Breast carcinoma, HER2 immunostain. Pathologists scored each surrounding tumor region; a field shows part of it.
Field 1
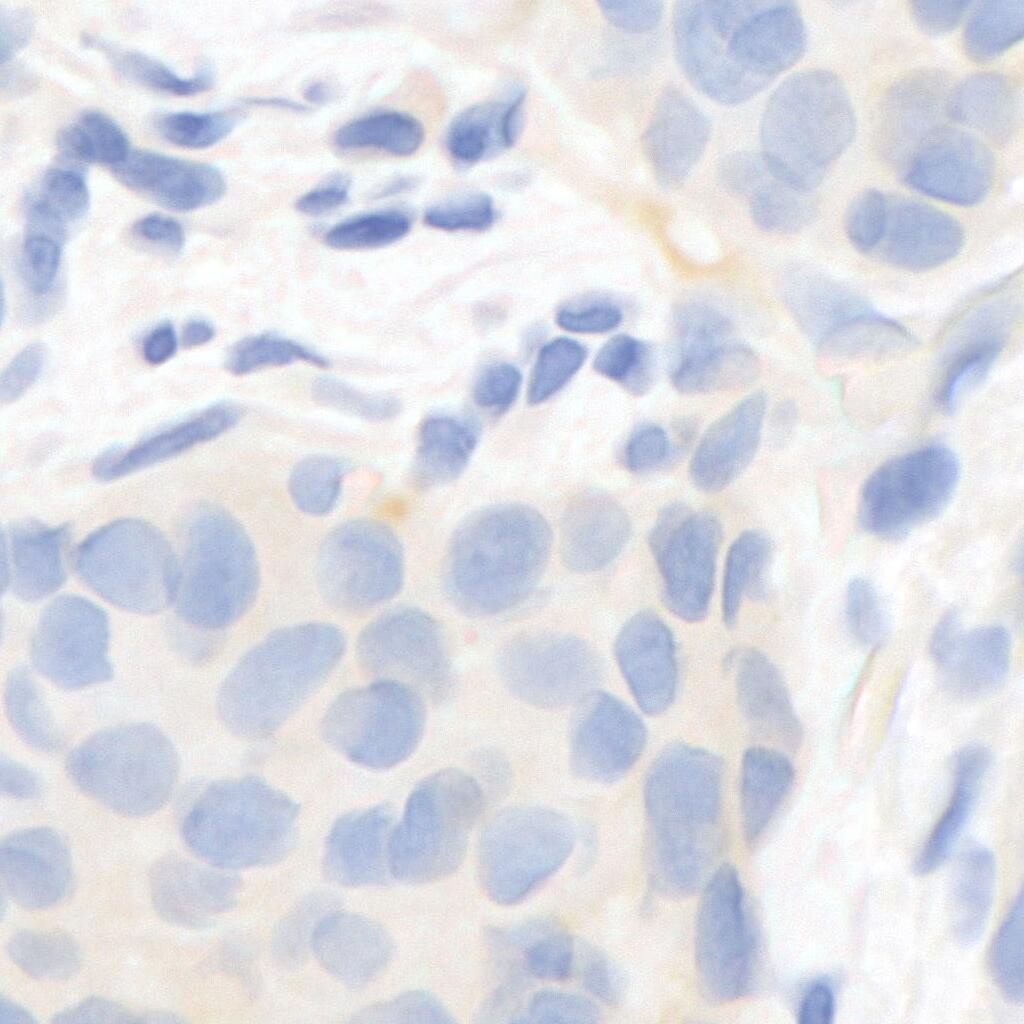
{"region_her2_score": "0", "interpretation": "negative"}
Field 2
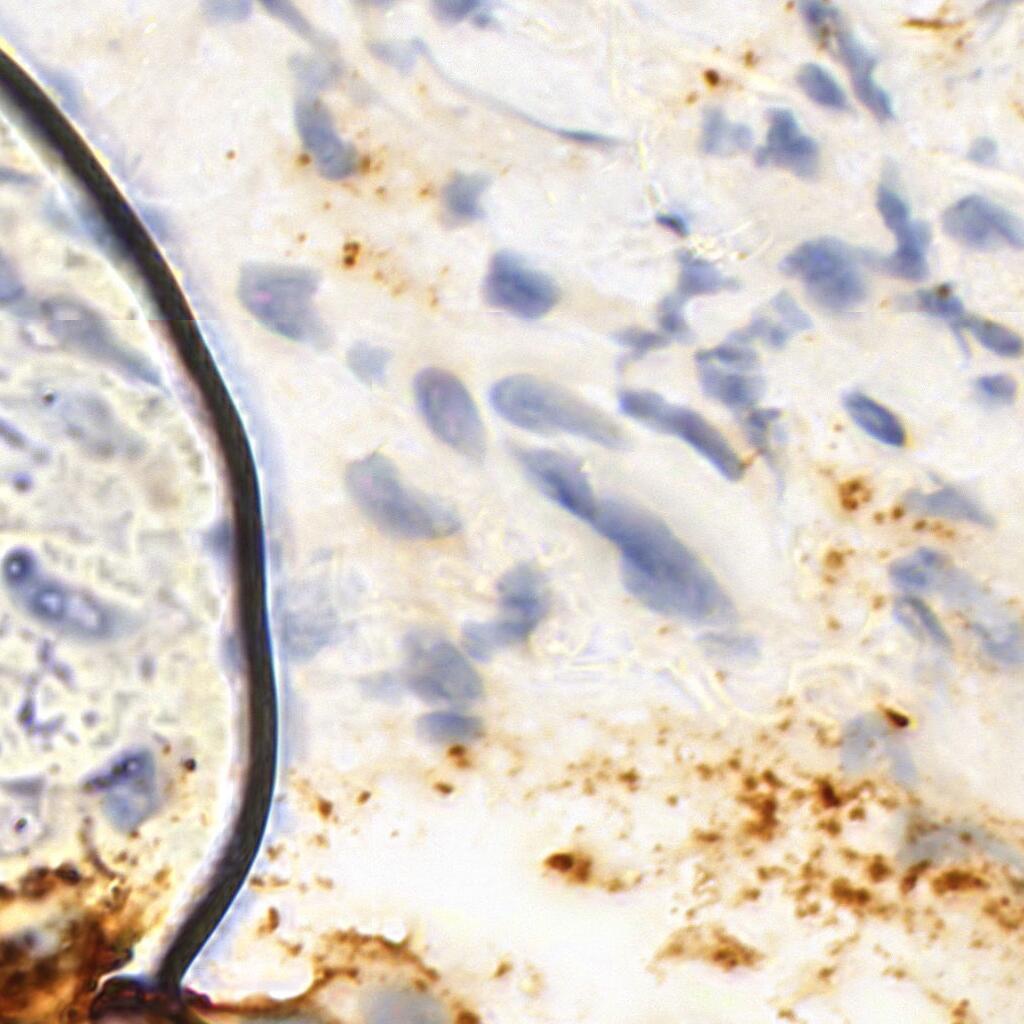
{"region_her2_score": "1+", "interpretation": "negative"}